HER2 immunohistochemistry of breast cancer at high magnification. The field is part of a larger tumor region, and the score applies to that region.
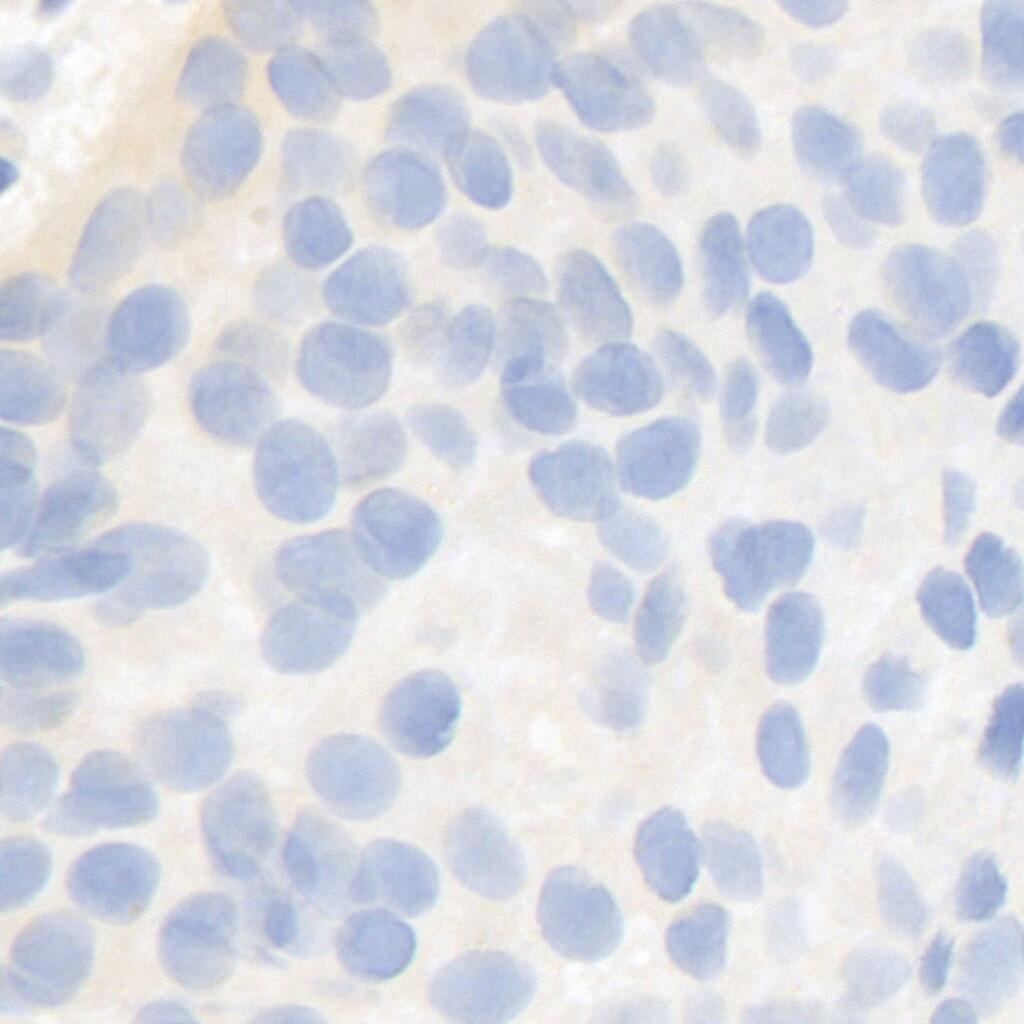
{"region_her2_score": "0", "interpretation": "negative"}